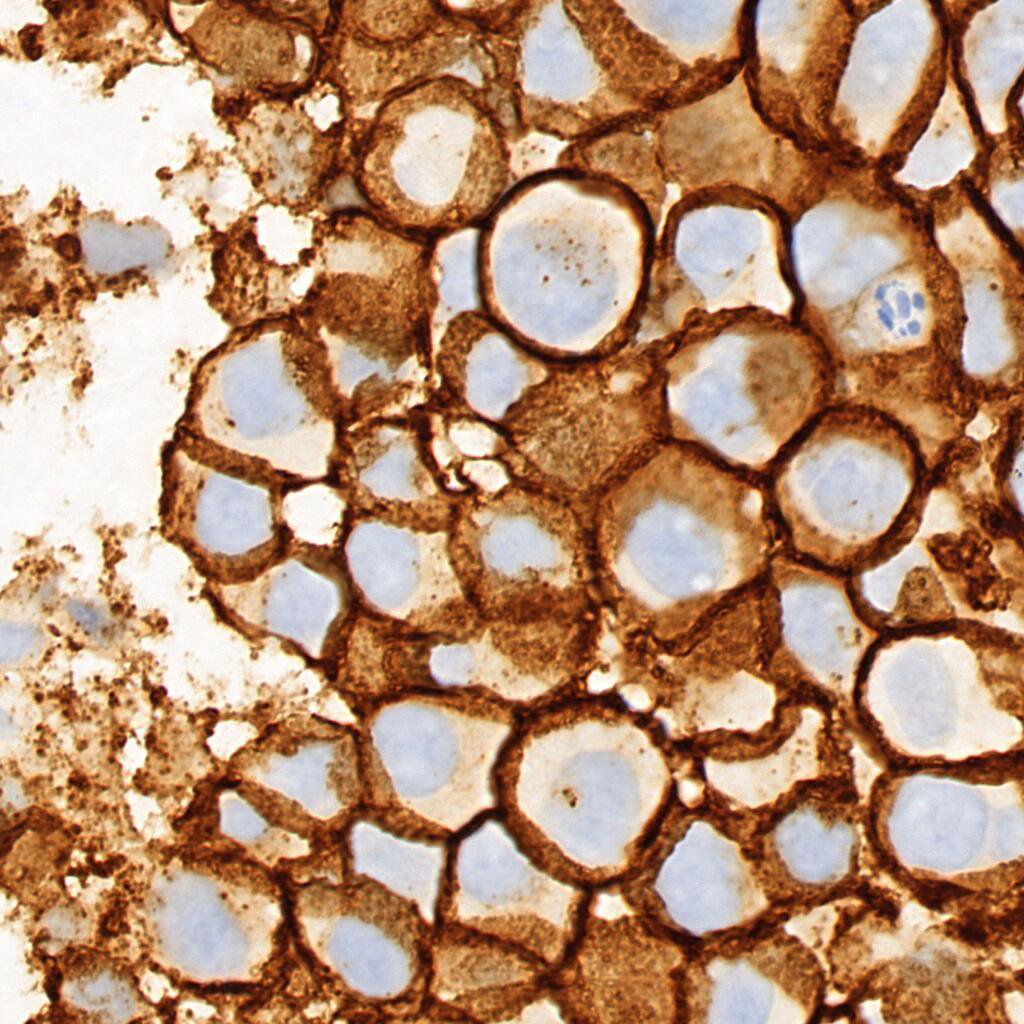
HER2 IHC of a breast tumor.
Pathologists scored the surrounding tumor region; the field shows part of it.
IHC score of the tumor region: 3+
Interpretation: positive